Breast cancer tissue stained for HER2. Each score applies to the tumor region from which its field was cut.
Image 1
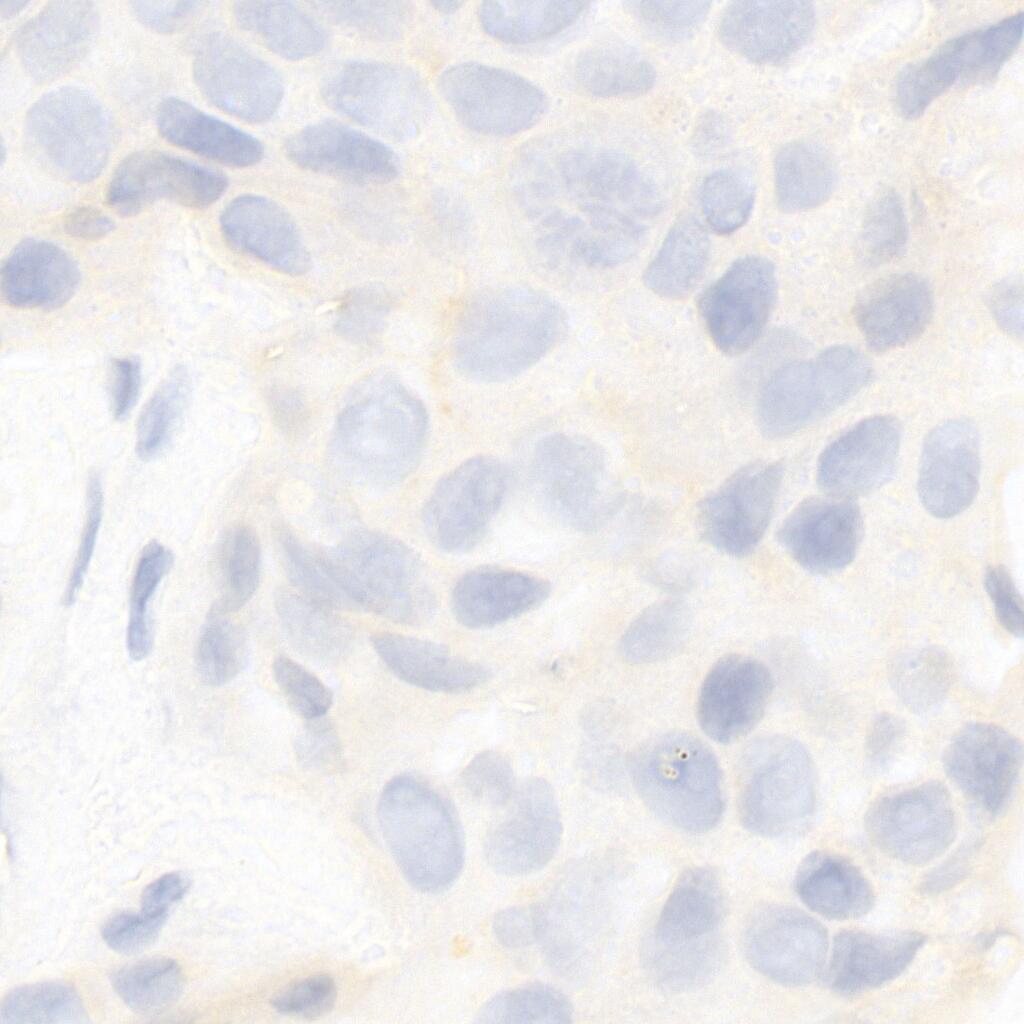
{"region_her2_ihc_score": "0", "interpretation": "negative"}
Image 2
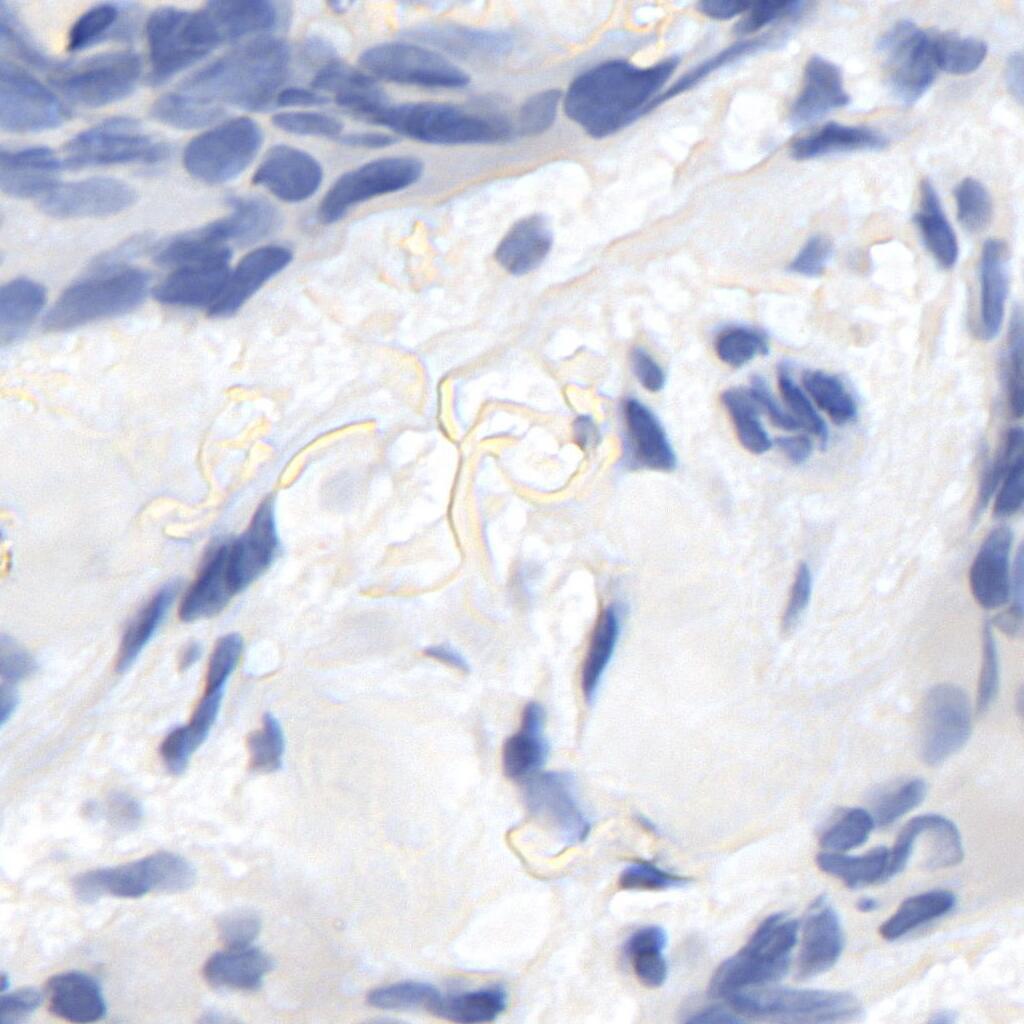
{"region_her2_score": "0", "interpretation": "negative"}
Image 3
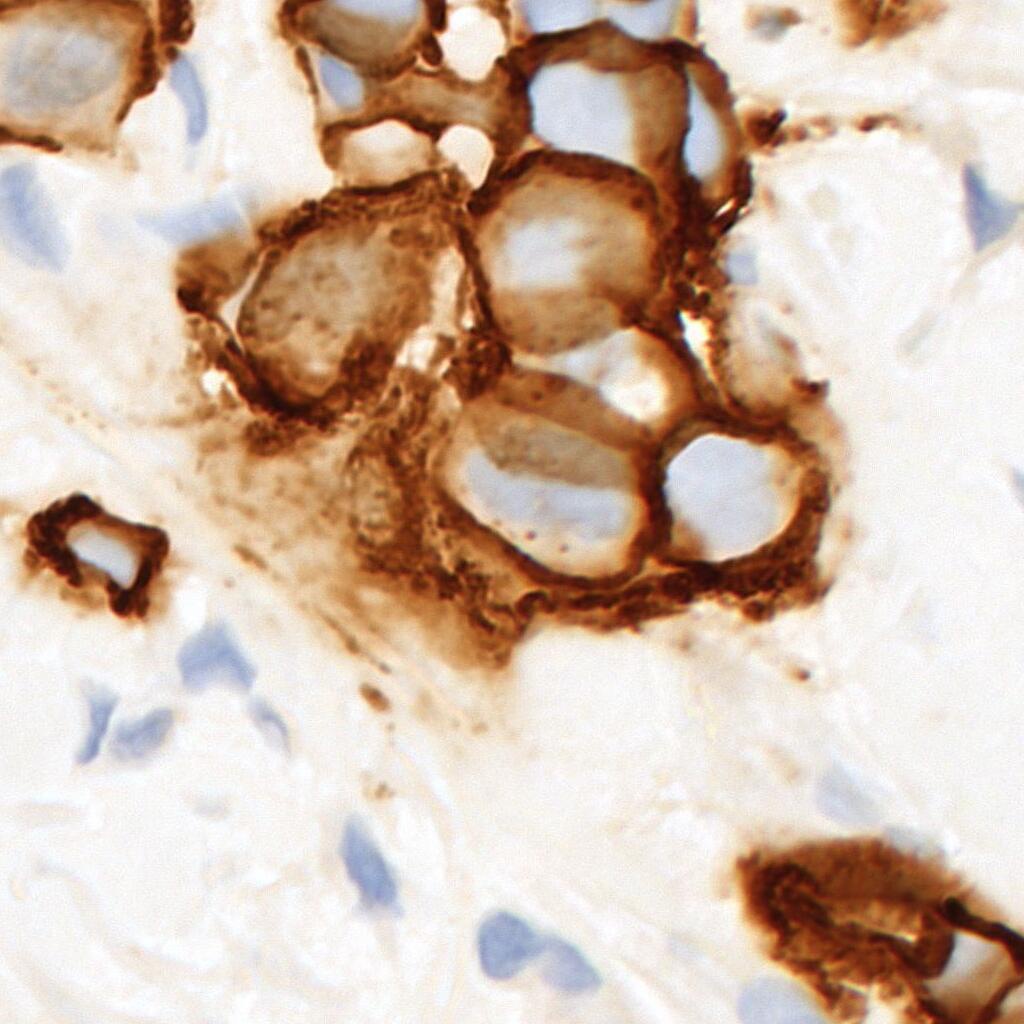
{"region_her2_score": "3+", "interpretation": "positive"}
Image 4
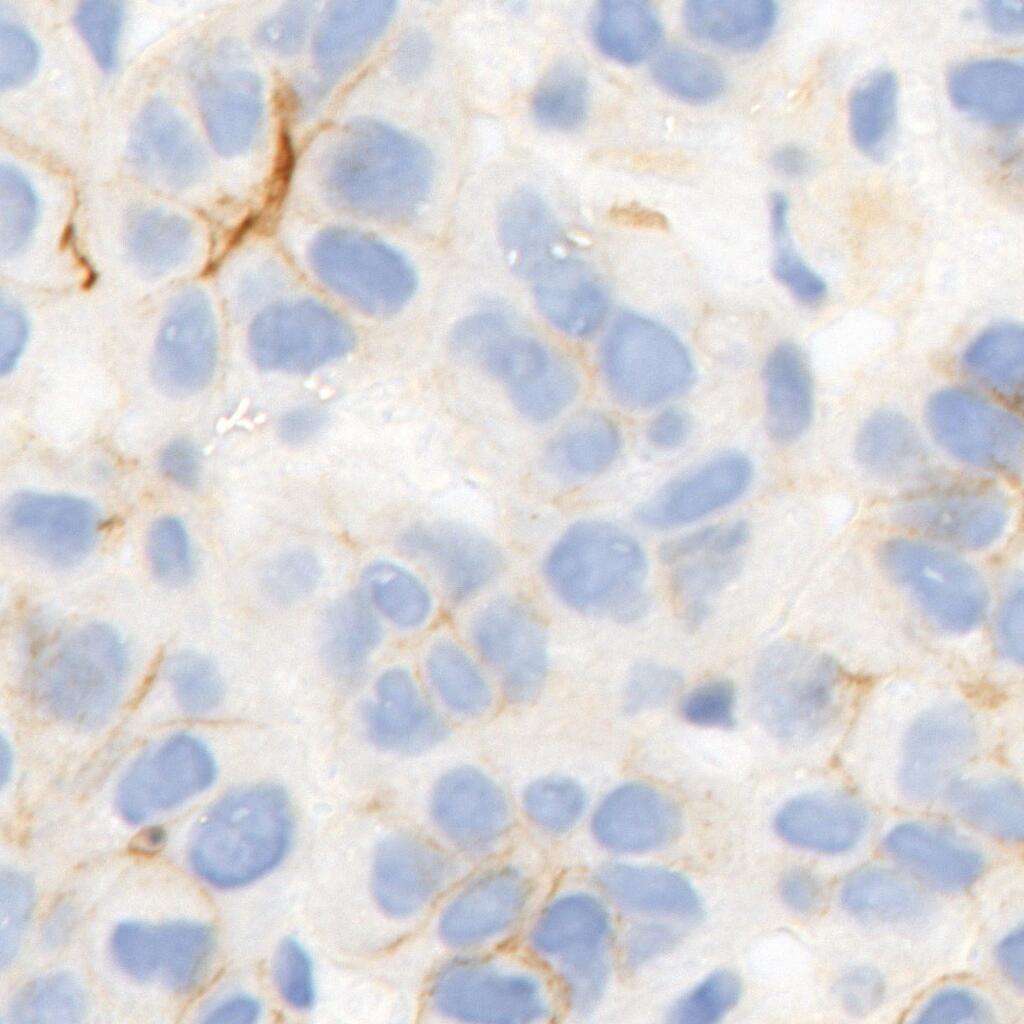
{"region_her2_score": "1+", "interpretation": "negative"}